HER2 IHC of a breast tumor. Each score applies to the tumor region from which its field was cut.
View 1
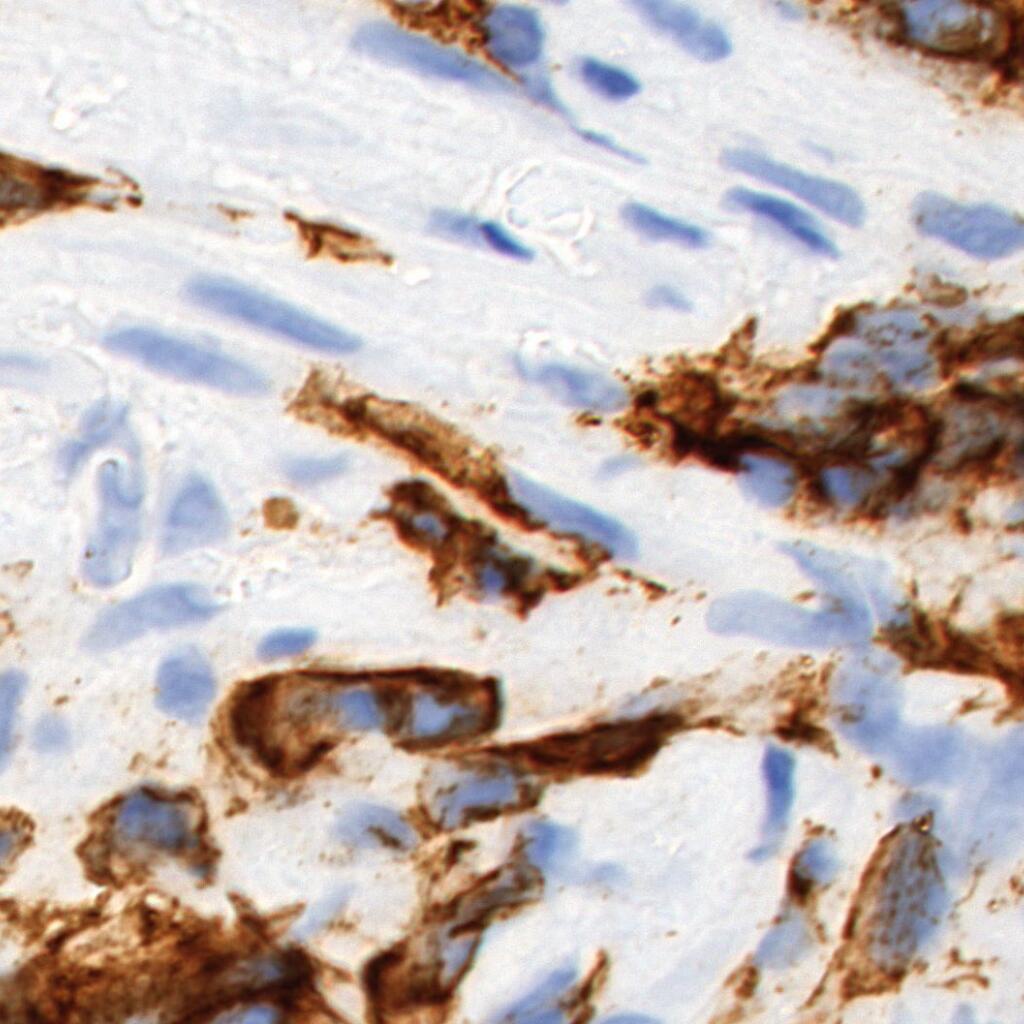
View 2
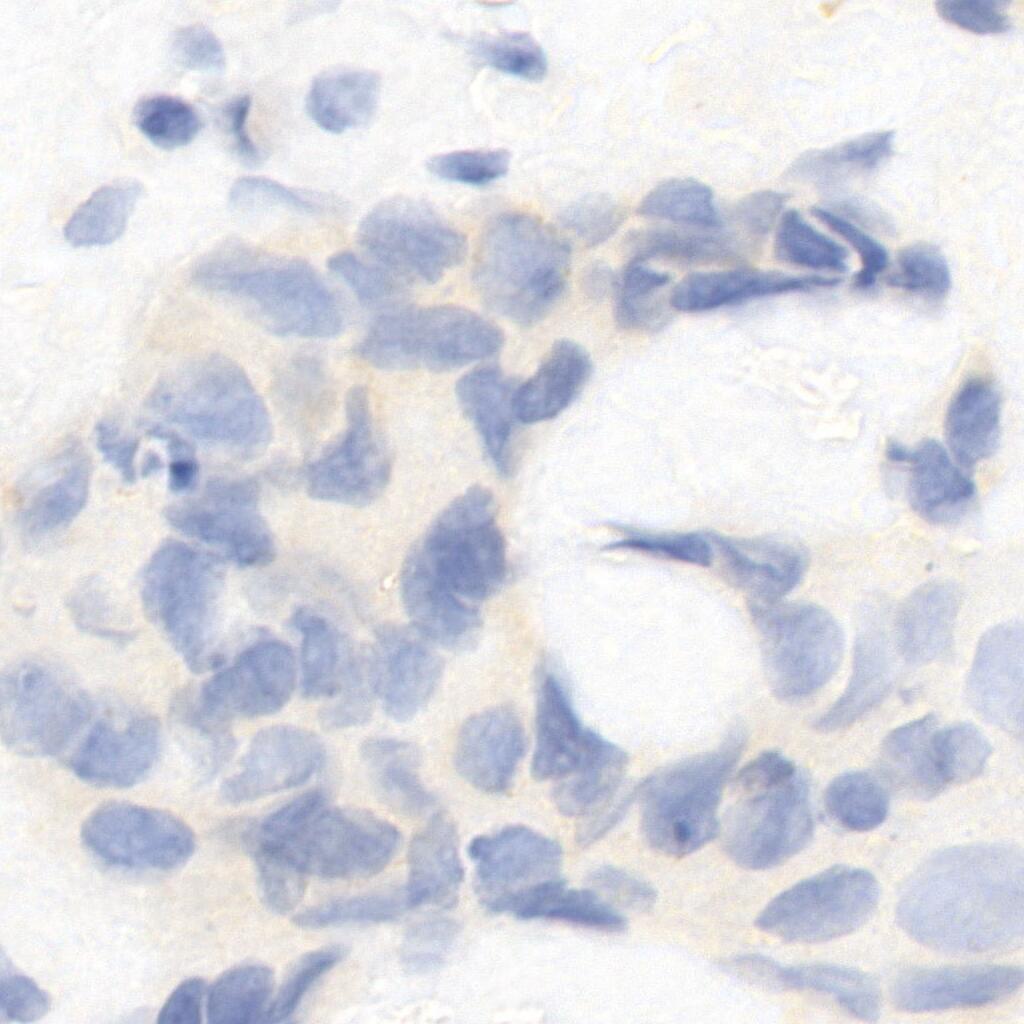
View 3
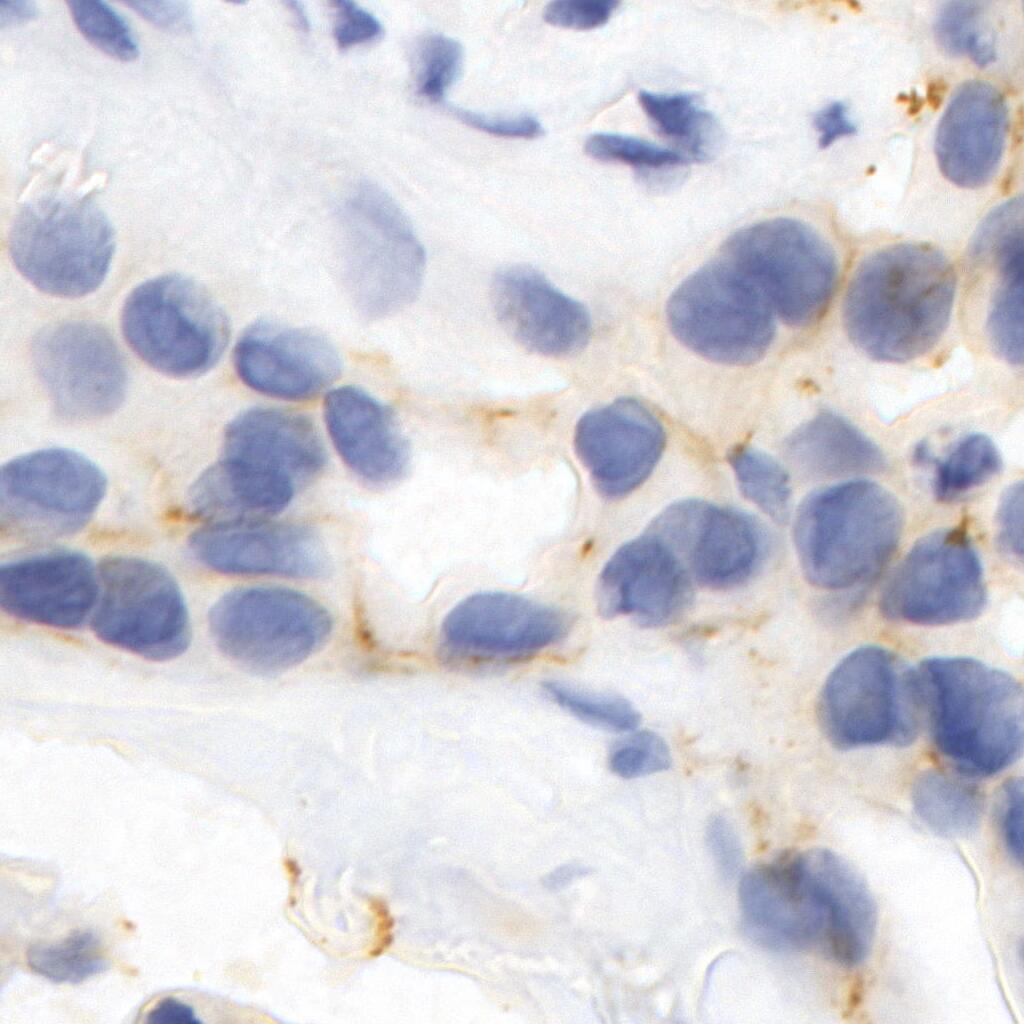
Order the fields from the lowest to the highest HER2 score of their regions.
View 2 (0), View 3 (1+), View 1 (3+).
View 1: positive.
View 2: negative.
View 3: negative.